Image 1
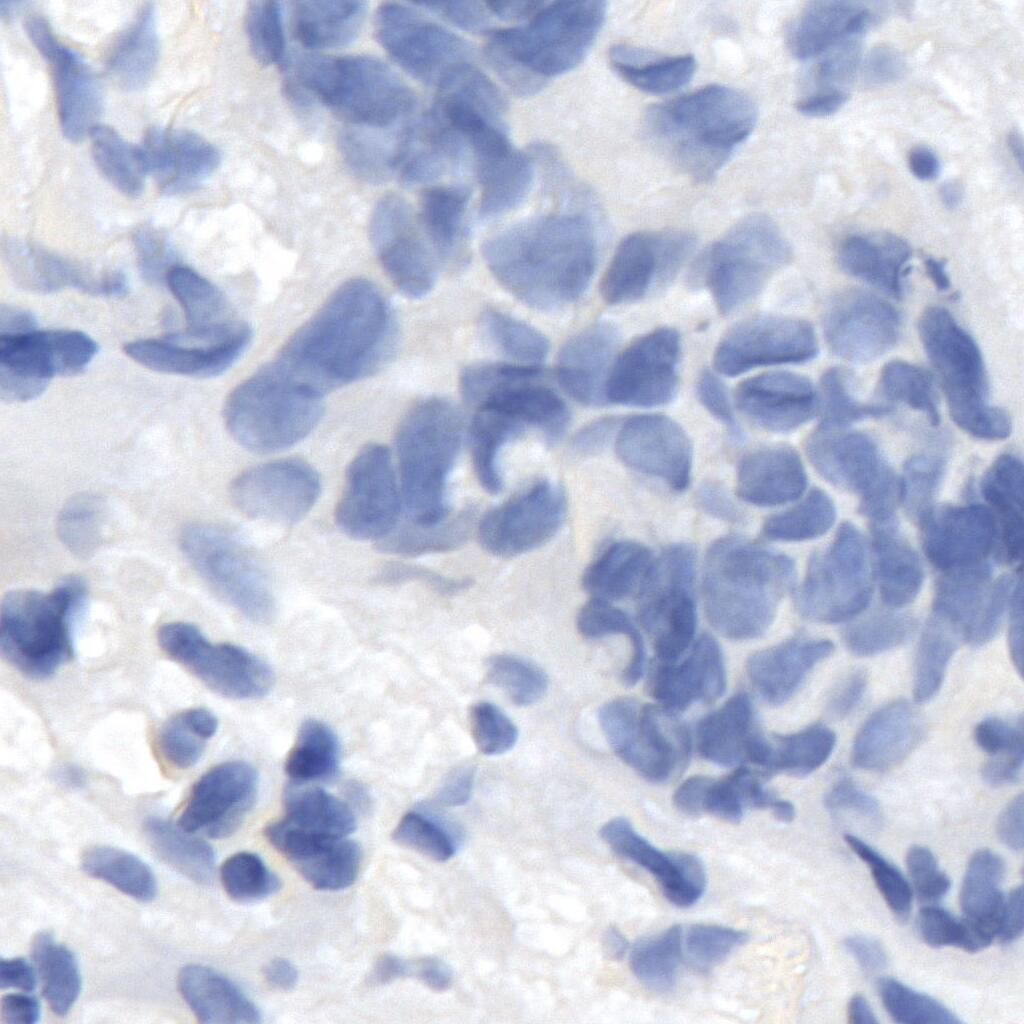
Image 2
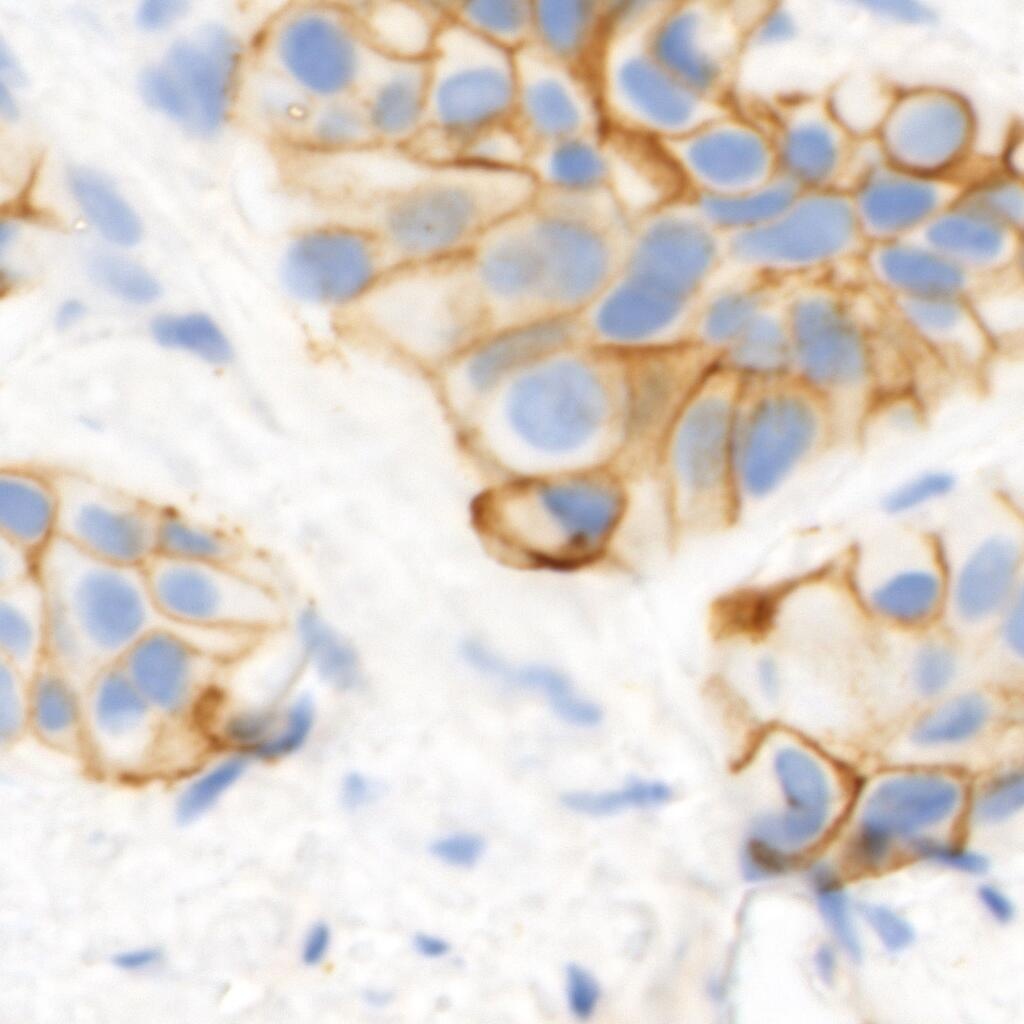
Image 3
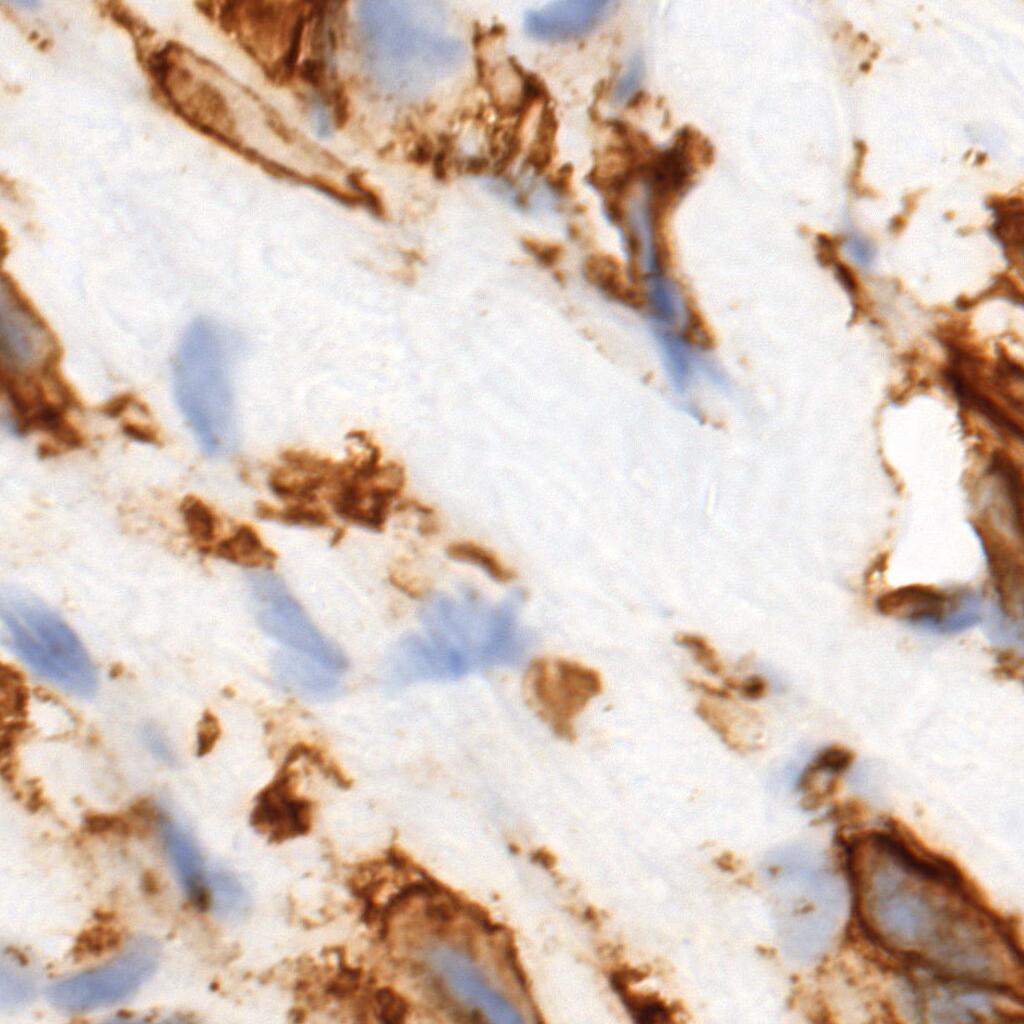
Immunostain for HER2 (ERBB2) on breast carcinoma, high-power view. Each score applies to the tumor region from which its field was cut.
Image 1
IHC score of the tumor region: 0
Interpretation: negative
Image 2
Region's HER2 IHC score: 2+
Interpretation: equivocal
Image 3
IHC score of the tumor region: 3+
Interpretation: positive